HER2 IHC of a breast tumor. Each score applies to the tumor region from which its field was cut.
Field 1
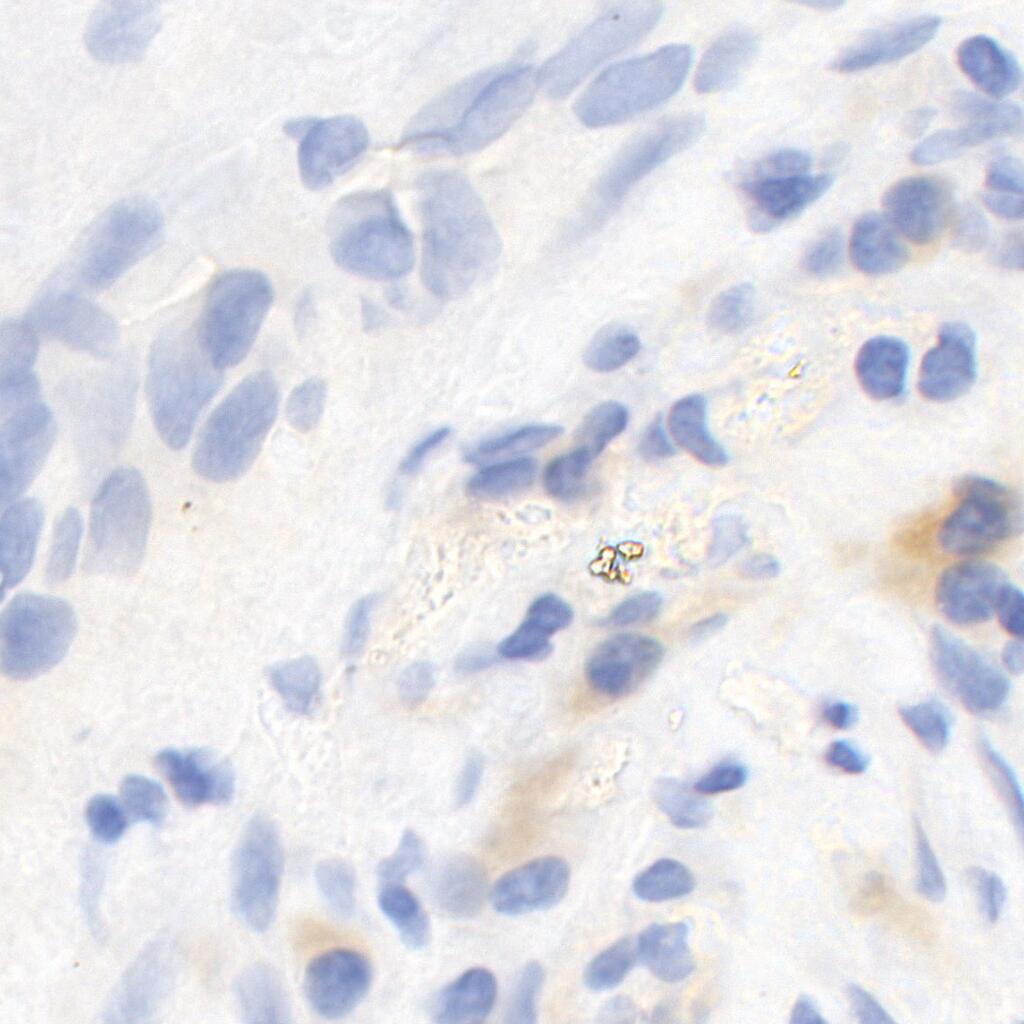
IHC score of the tumor region: 0
Interpretation: negative
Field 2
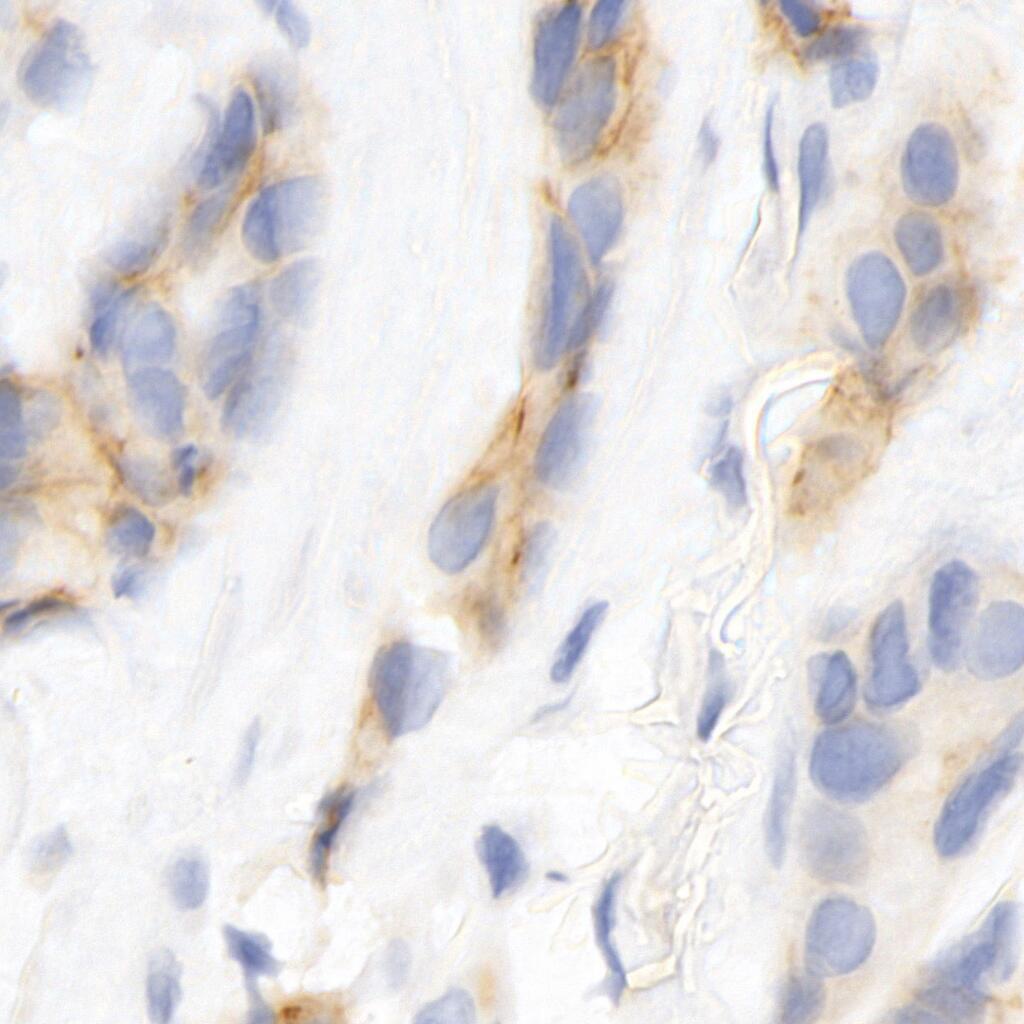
HER2 score of the region: 1+
Interpretation: negative